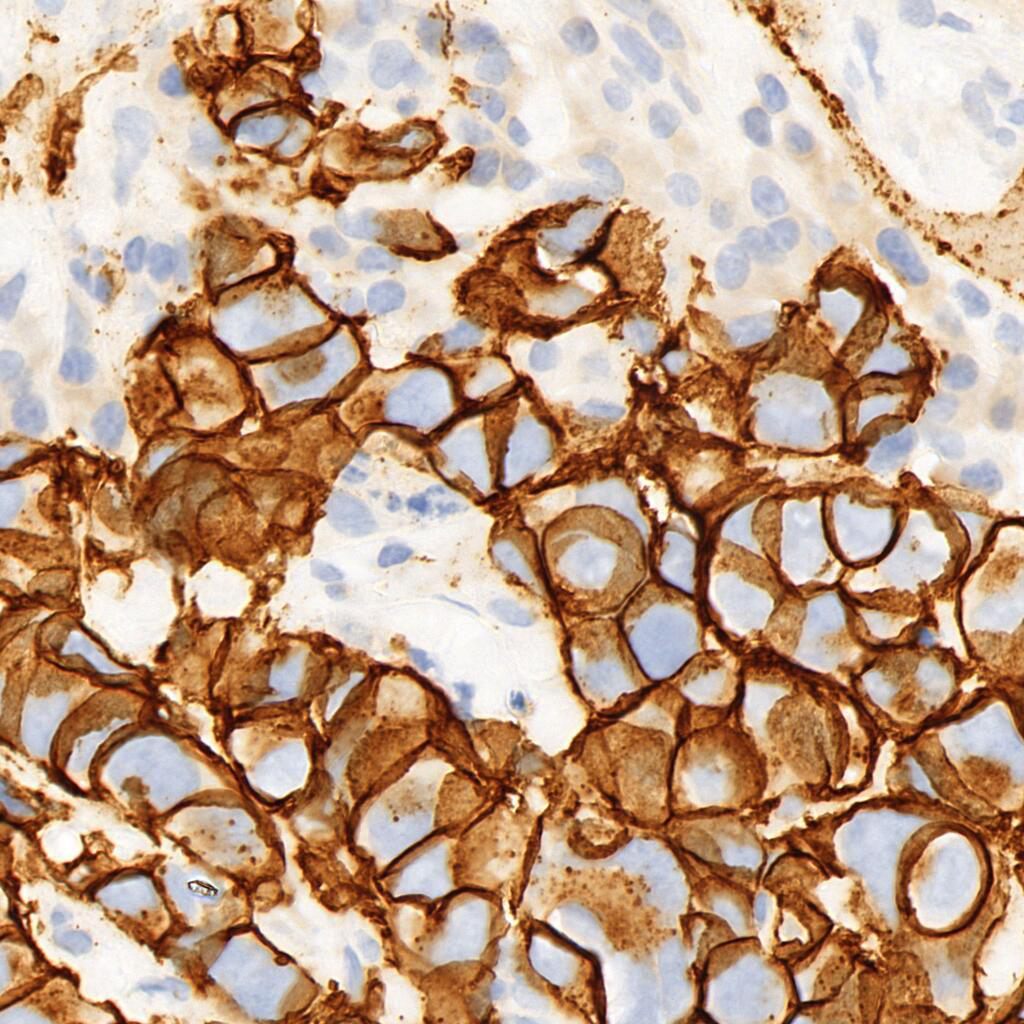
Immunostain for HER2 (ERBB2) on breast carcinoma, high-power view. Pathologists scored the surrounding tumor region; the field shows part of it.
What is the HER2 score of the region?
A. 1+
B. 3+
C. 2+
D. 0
B. 3+